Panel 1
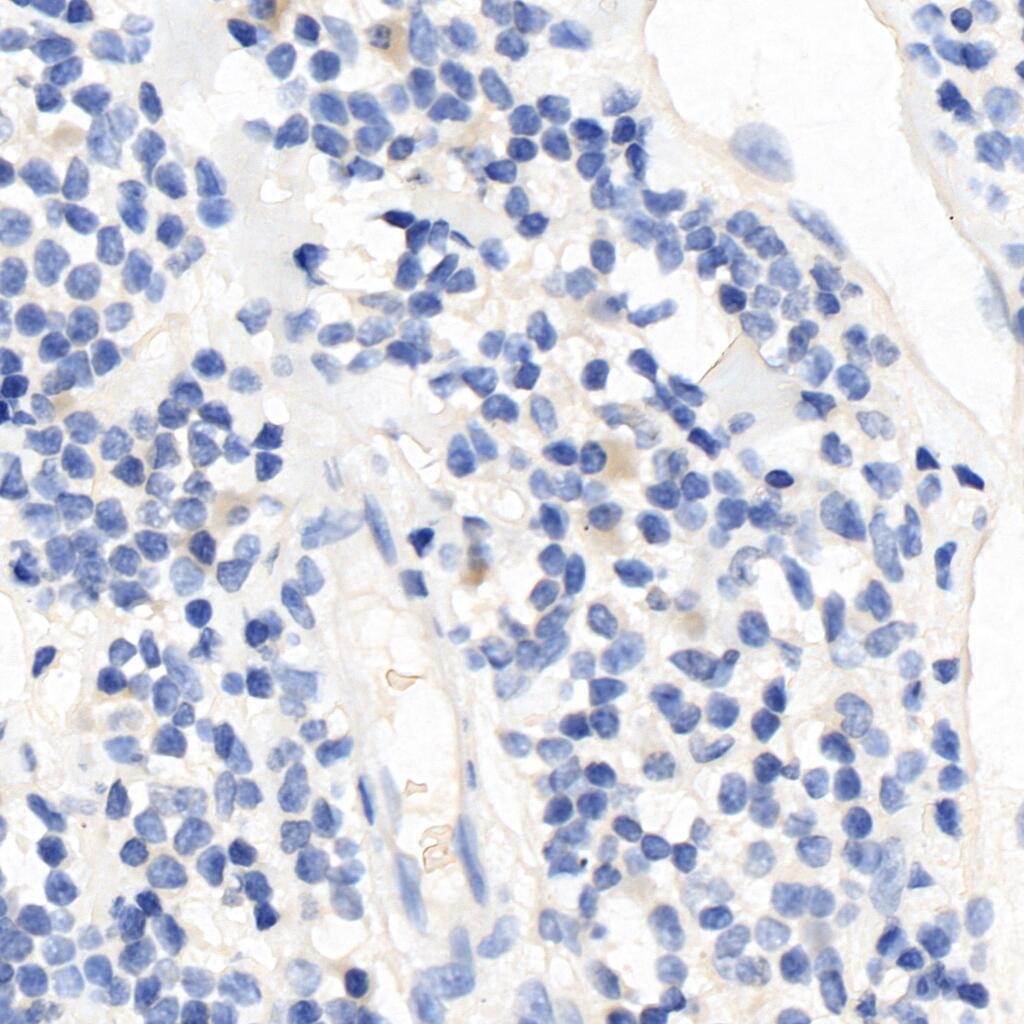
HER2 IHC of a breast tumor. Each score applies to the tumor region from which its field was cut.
The region scores 0, which is negative. One field does not decide a patient's score, which is read over all tumor cells in the specimen.
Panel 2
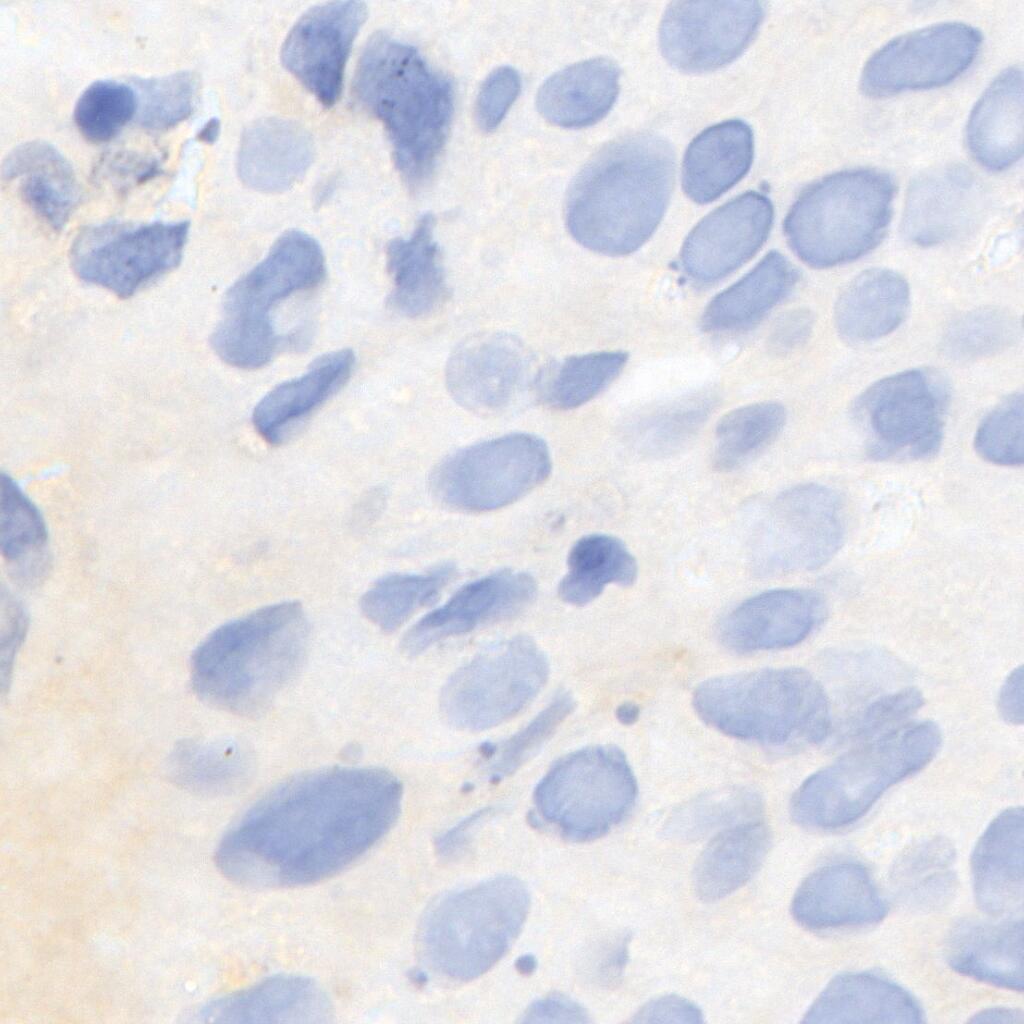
HER2 score of the region: 0 (negative).